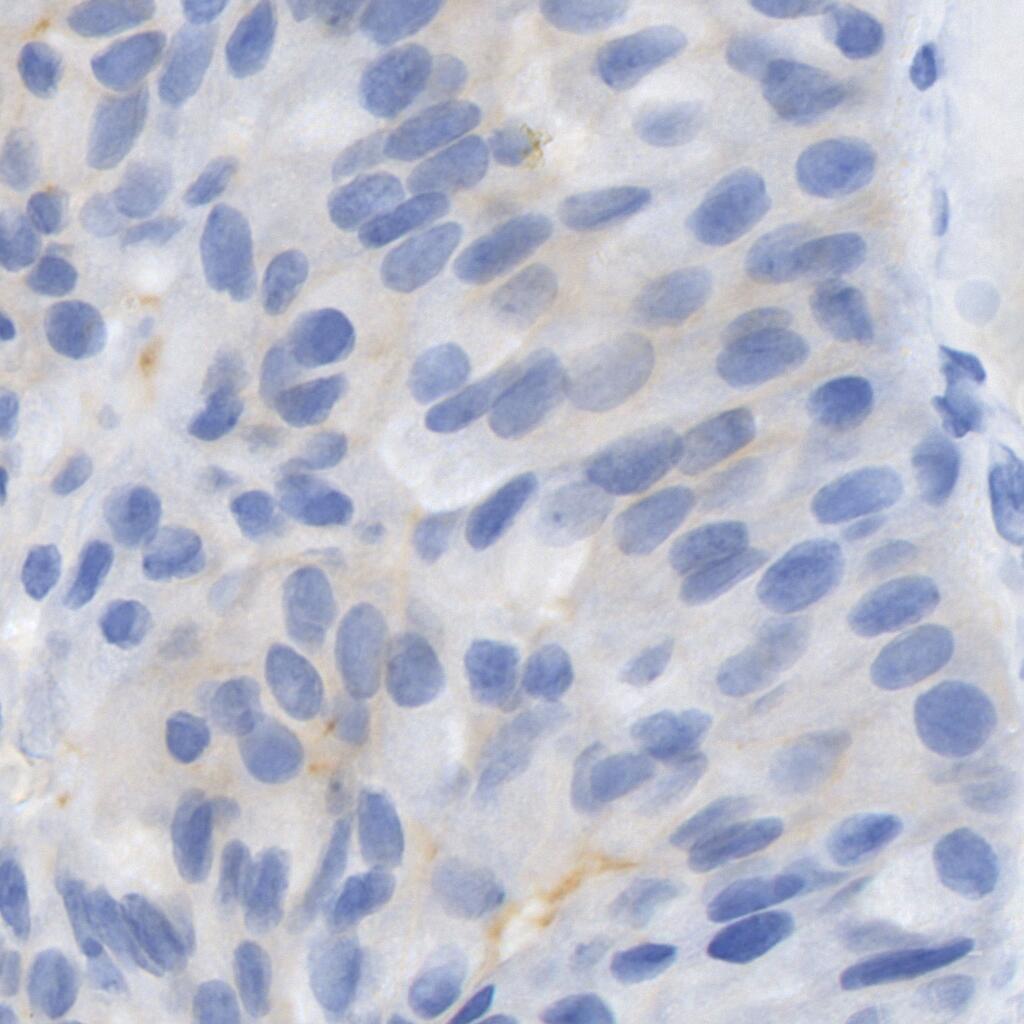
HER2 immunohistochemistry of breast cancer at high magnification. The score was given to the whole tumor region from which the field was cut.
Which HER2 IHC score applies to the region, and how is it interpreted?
The region is negative for HER2 by immunohistochemistry (score 0).